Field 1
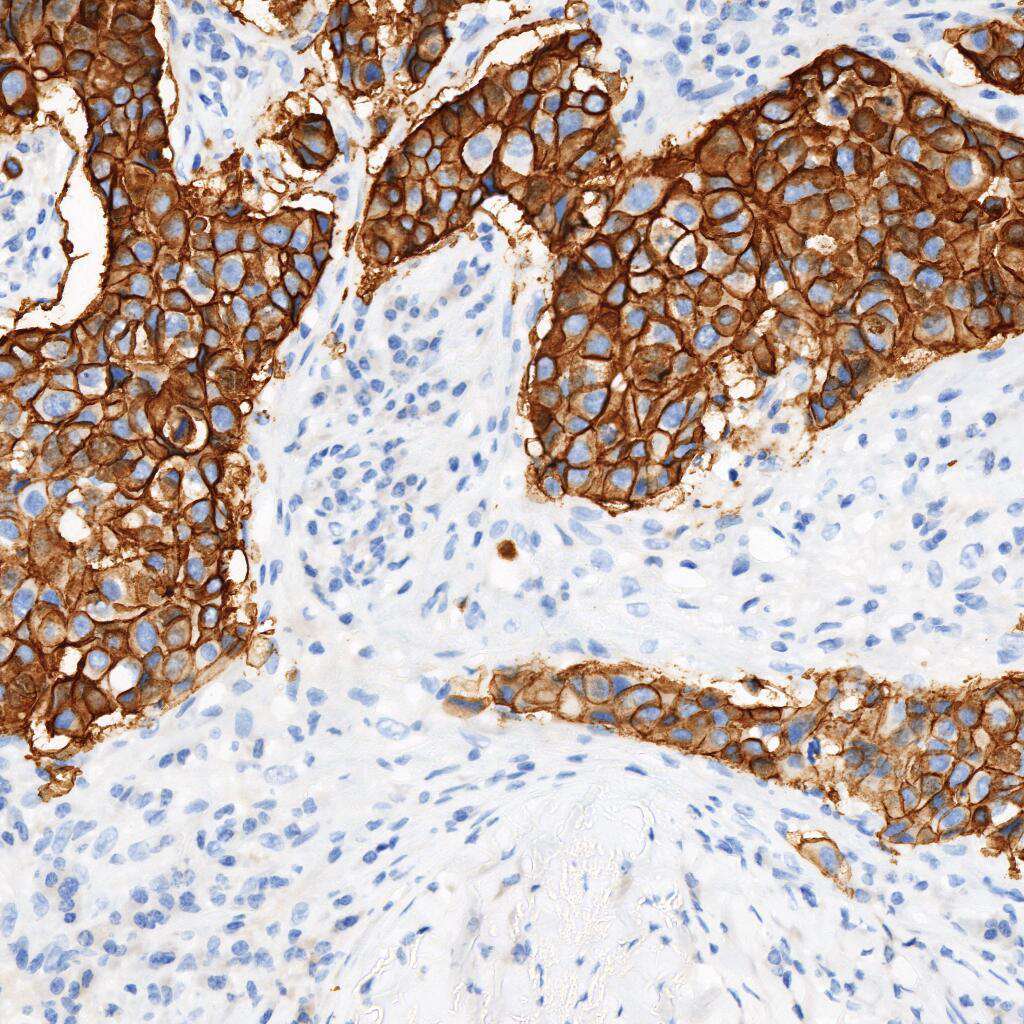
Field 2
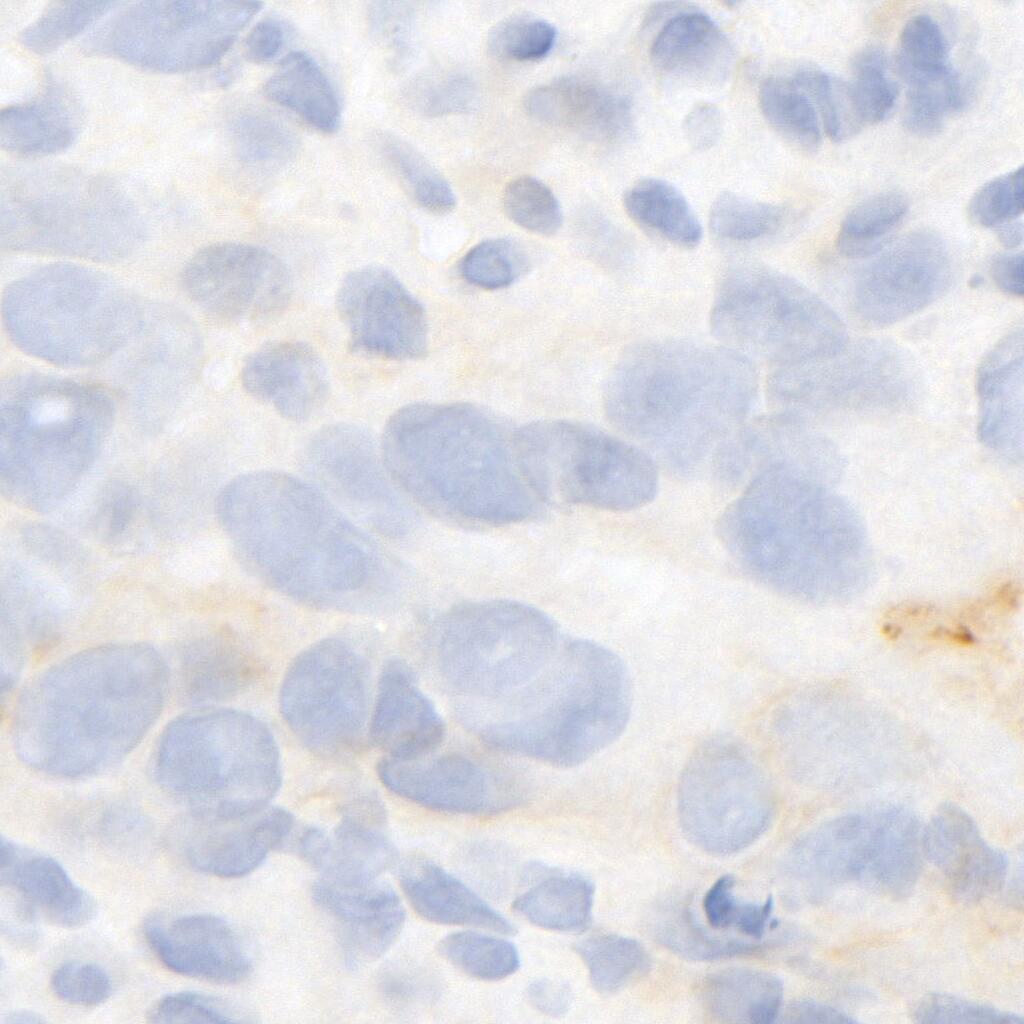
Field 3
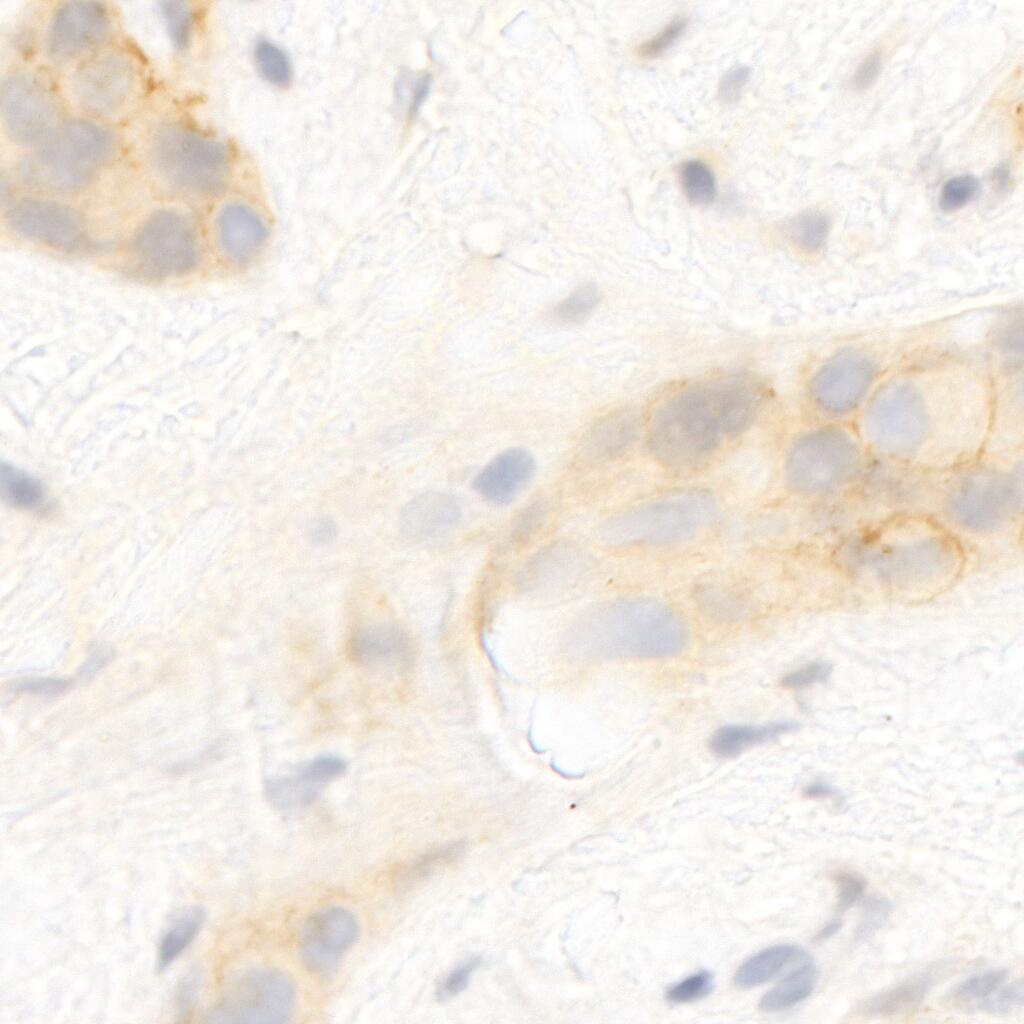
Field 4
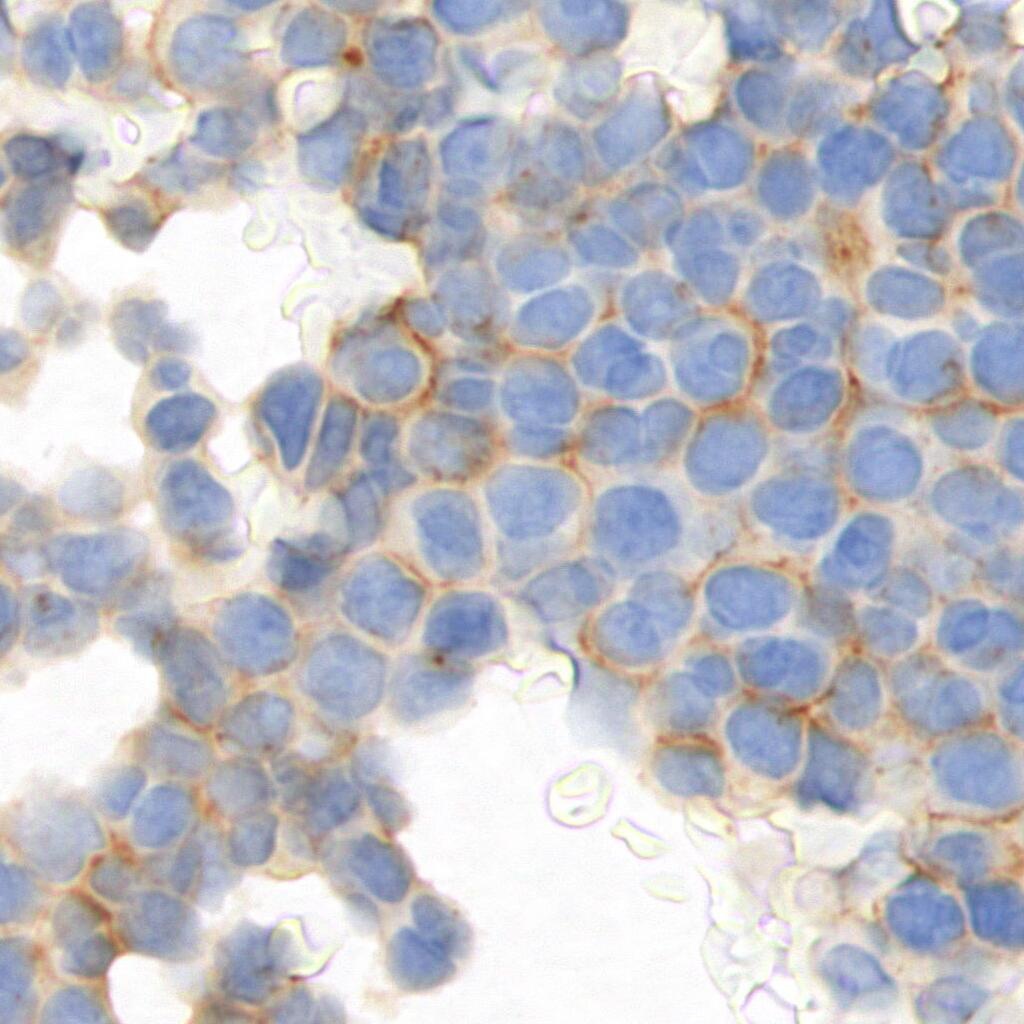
Immunostain for HER2 (ERBB2) on breast carcinoma, high-power view.
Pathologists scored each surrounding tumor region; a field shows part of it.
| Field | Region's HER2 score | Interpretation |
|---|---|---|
| 1 | 3+ | positive |
| 2 | 0 | negative |
| 3 | 1+ | negative |
| 4 | 1+ | negative |